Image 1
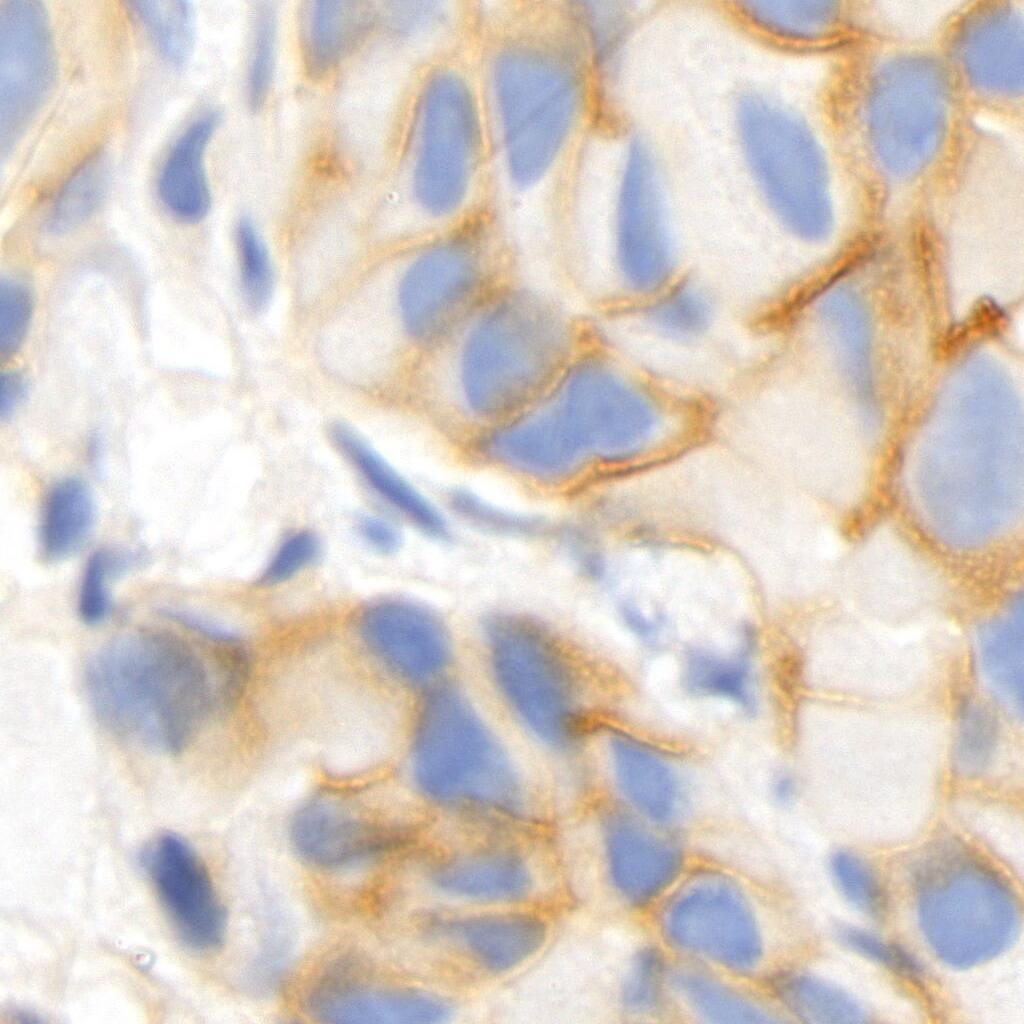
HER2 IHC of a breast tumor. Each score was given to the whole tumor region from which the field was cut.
Region's HER2 IHC score: 2+
Interpretation: equivocal
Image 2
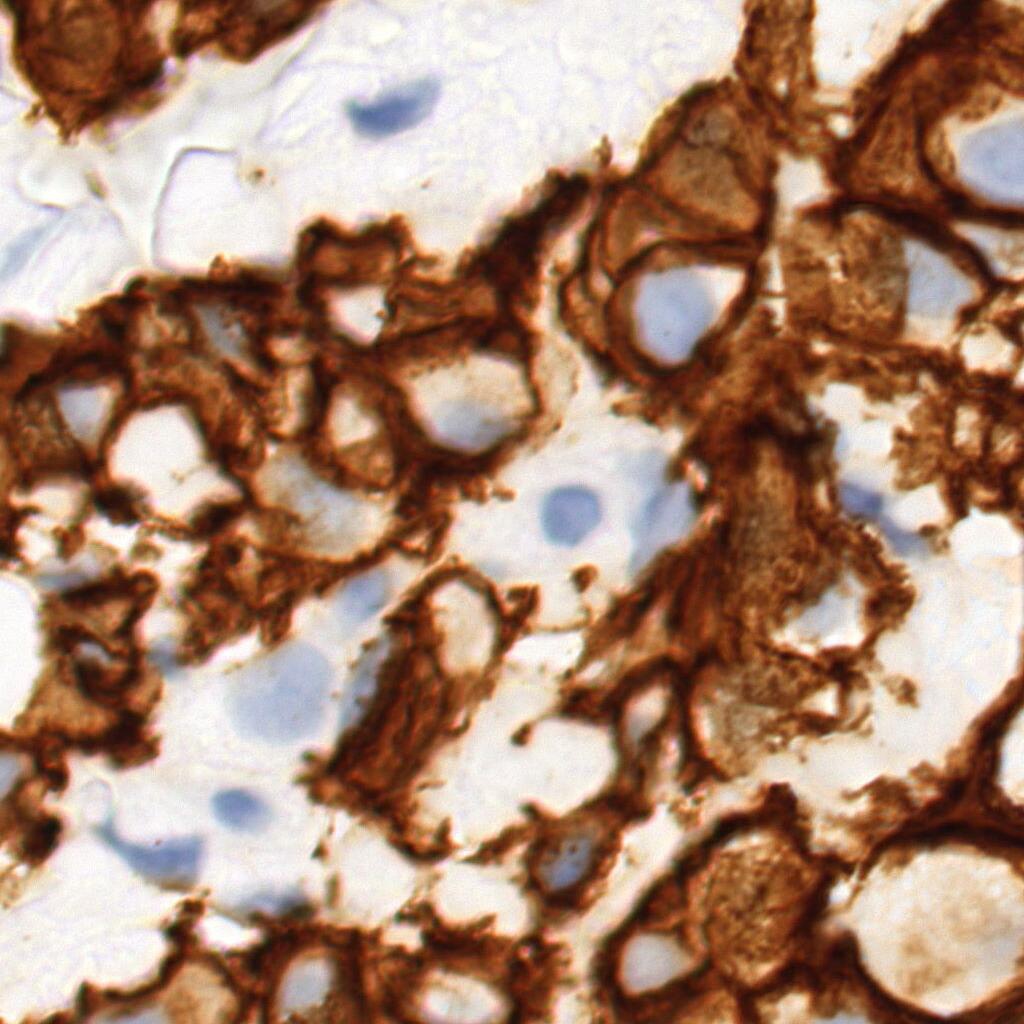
IHC score of the tumor region: 3+
Interpretation: positive
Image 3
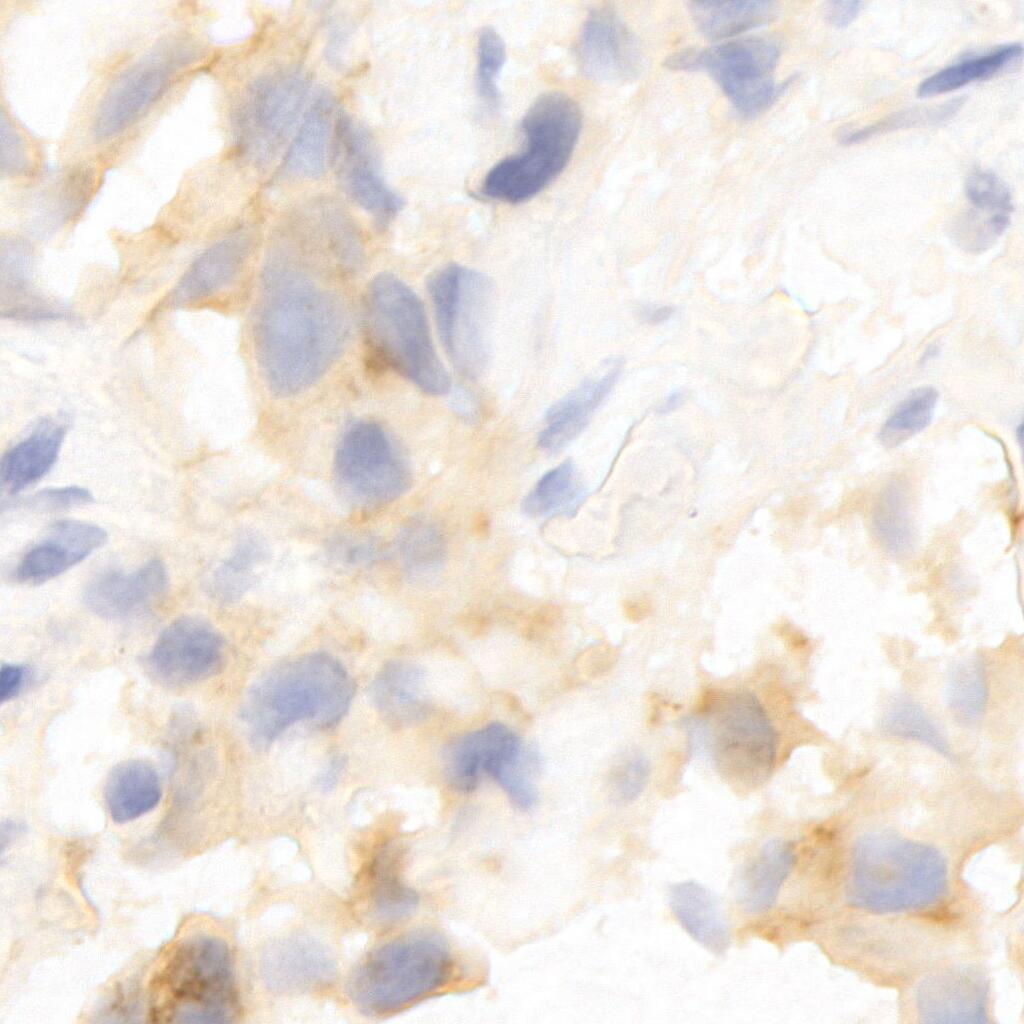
Region's HER2 IHC score: 1+
Interpretation: negative
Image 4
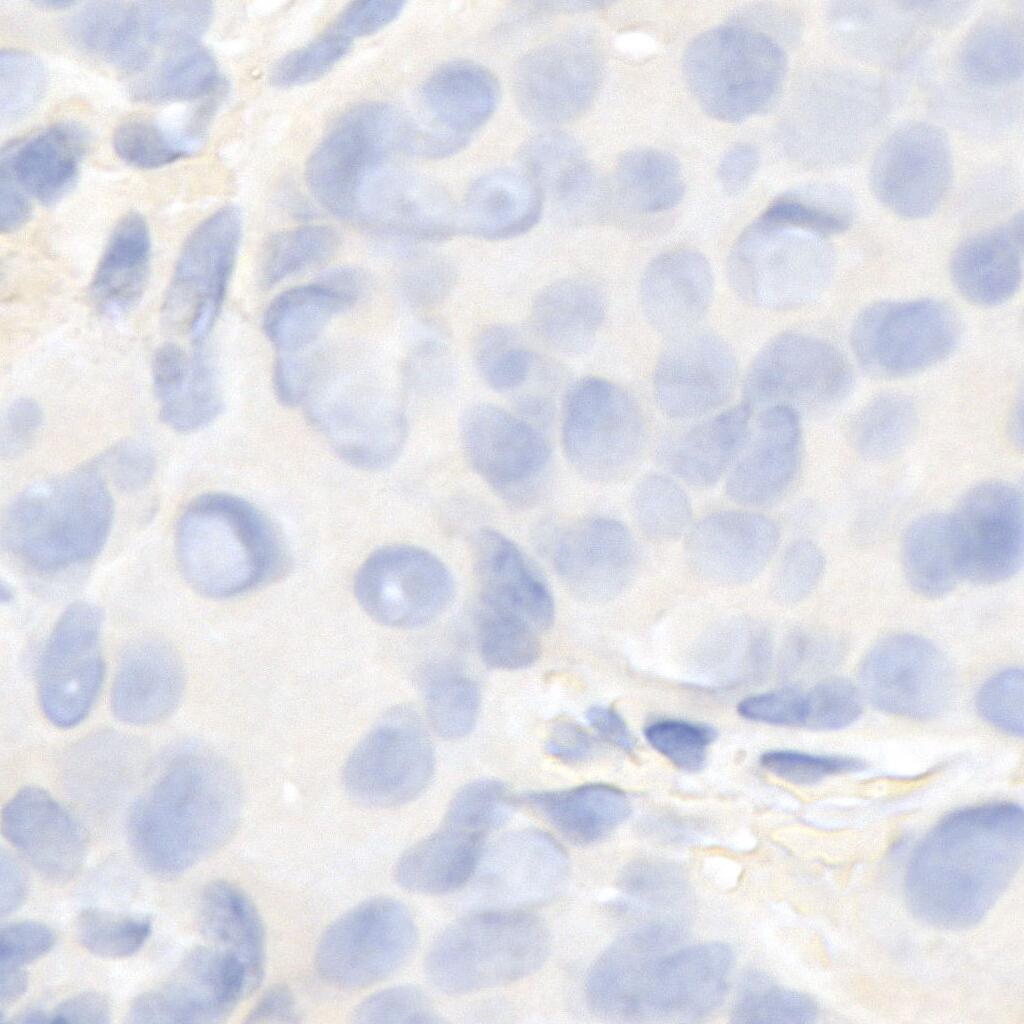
IHC score of the tumor region: 0
Interpretation: negative